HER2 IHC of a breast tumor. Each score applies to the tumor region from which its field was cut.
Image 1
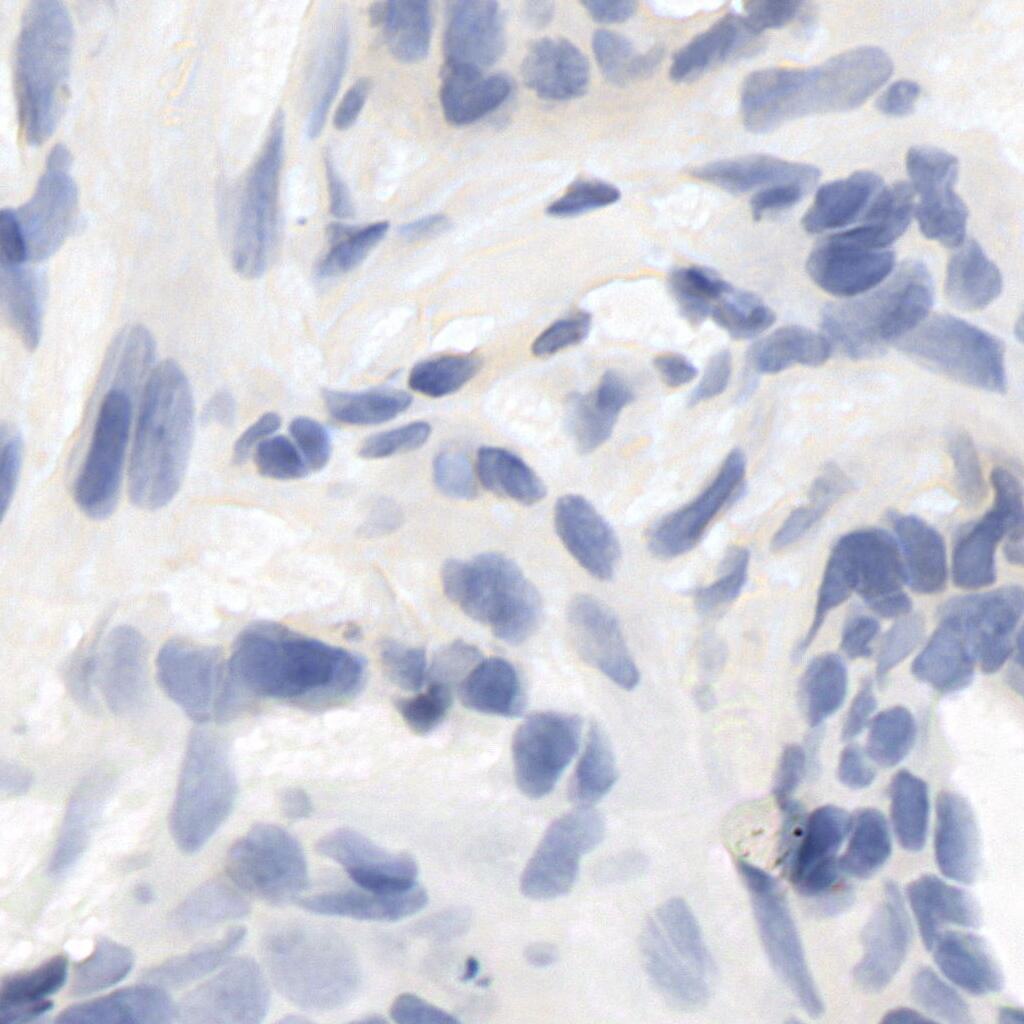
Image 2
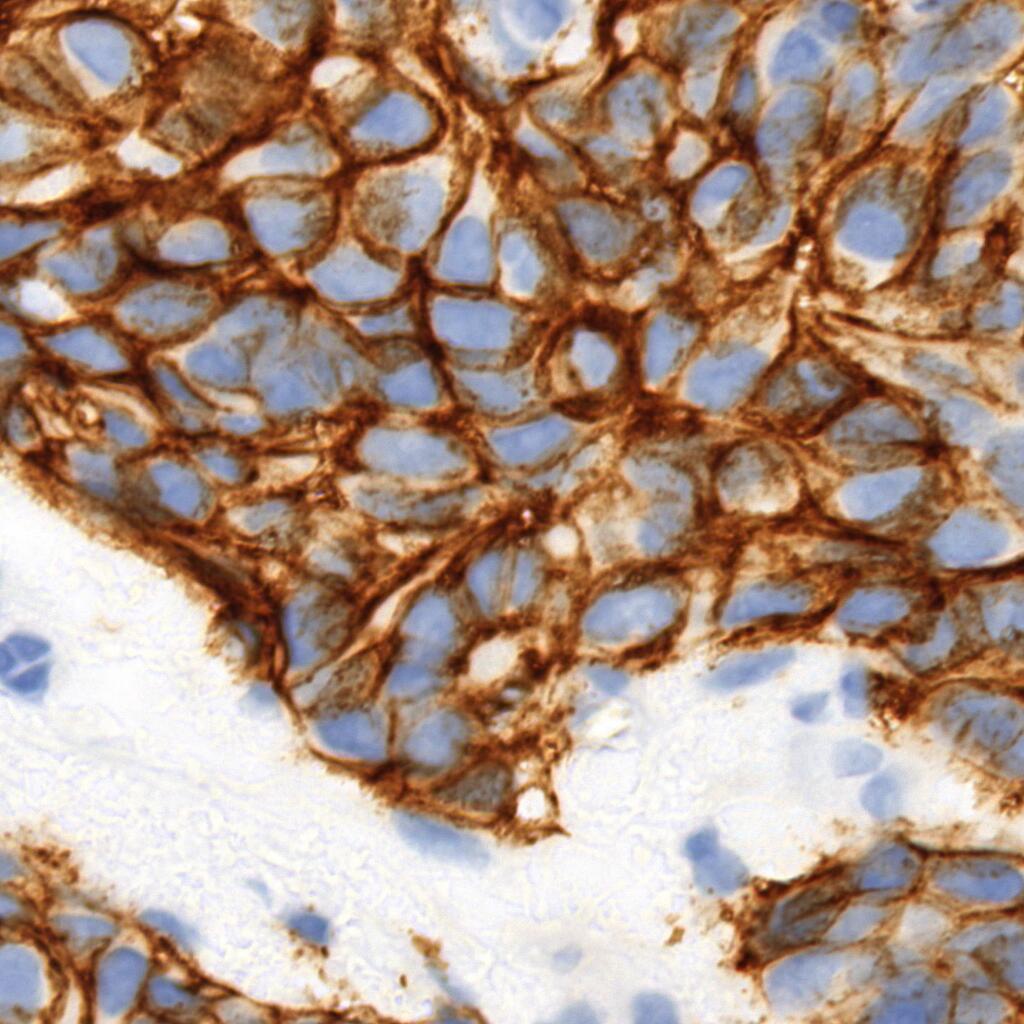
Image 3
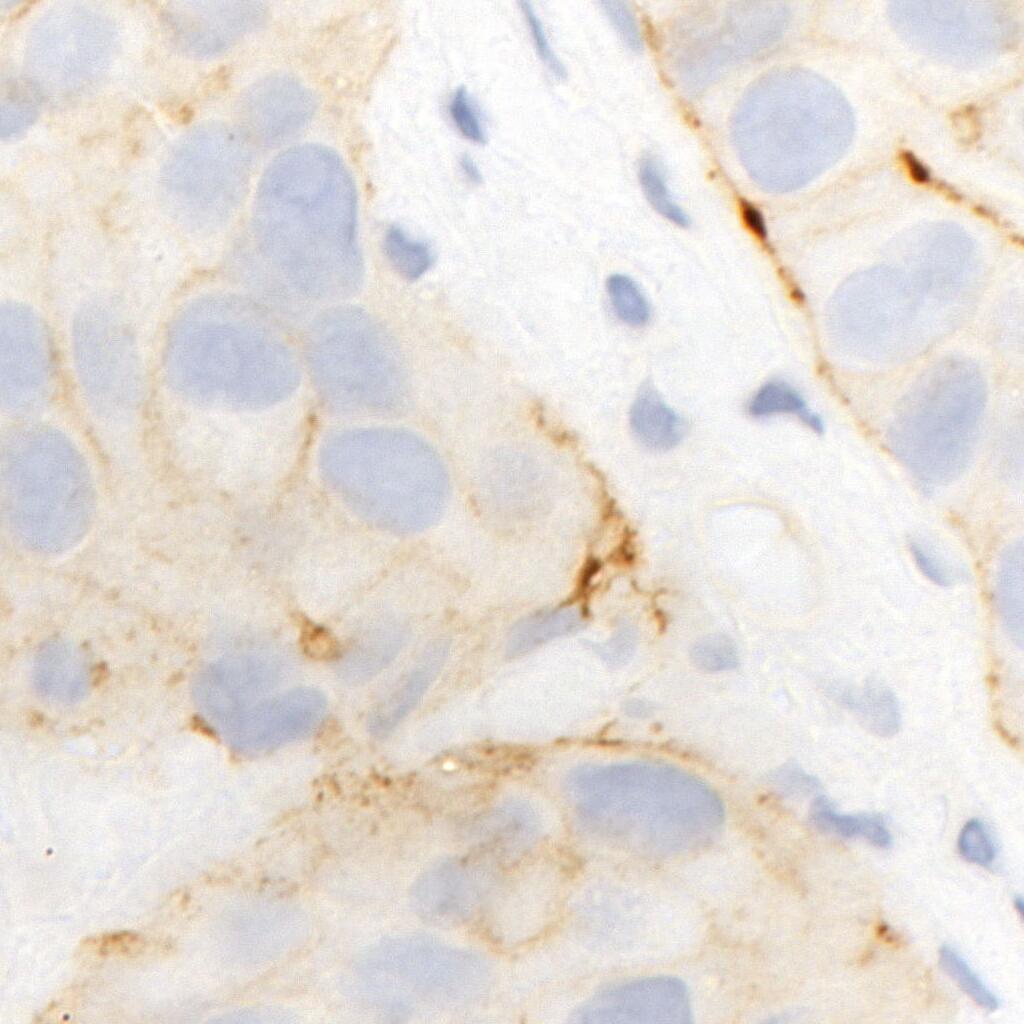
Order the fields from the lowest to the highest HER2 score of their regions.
Image 1 (0), Image 3 (1+), Image 2 (3+).
Image 1: negative.
Image 2: positive.
Image 3: negative.